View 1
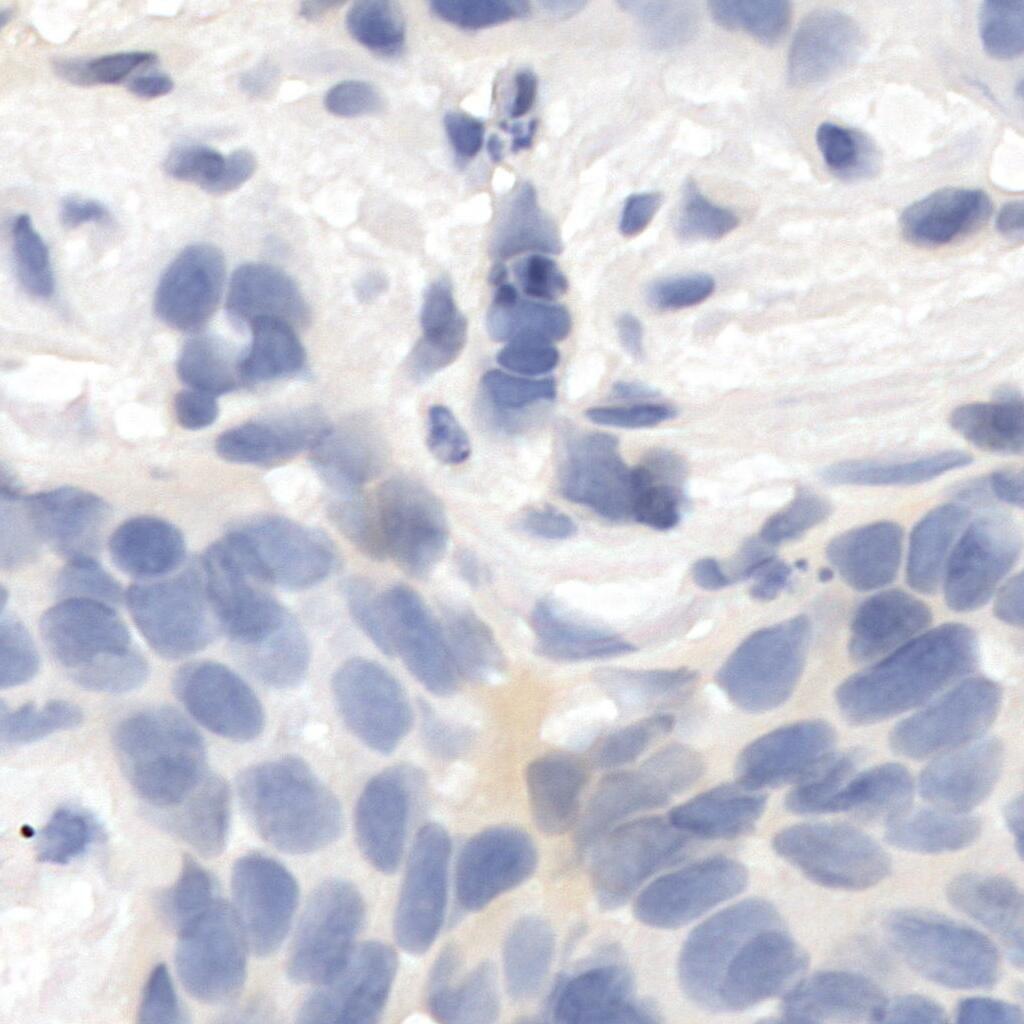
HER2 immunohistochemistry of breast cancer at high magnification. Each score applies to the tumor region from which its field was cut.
The region scores 0, which is negative.
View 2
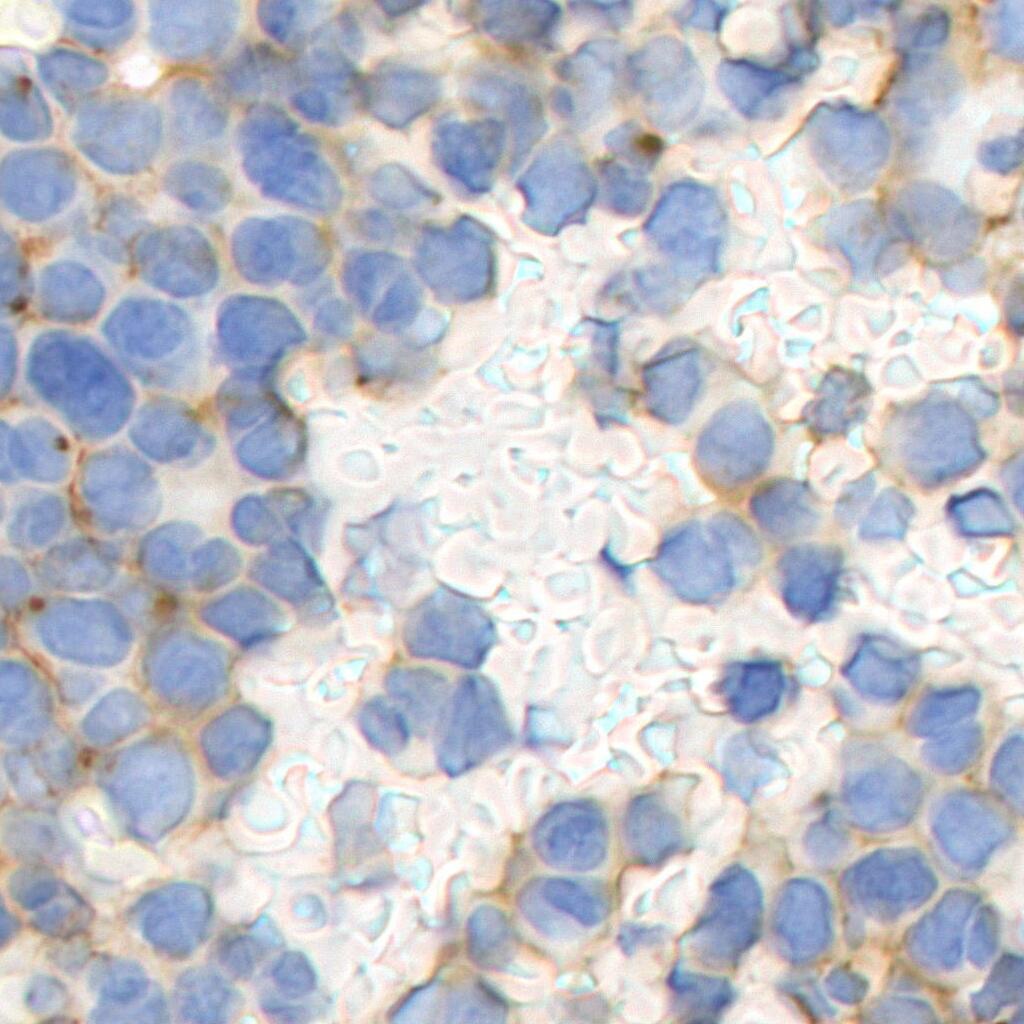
HER2 score of the region: 1+, negative. This score means faint or weak, incomplete membrane staining.
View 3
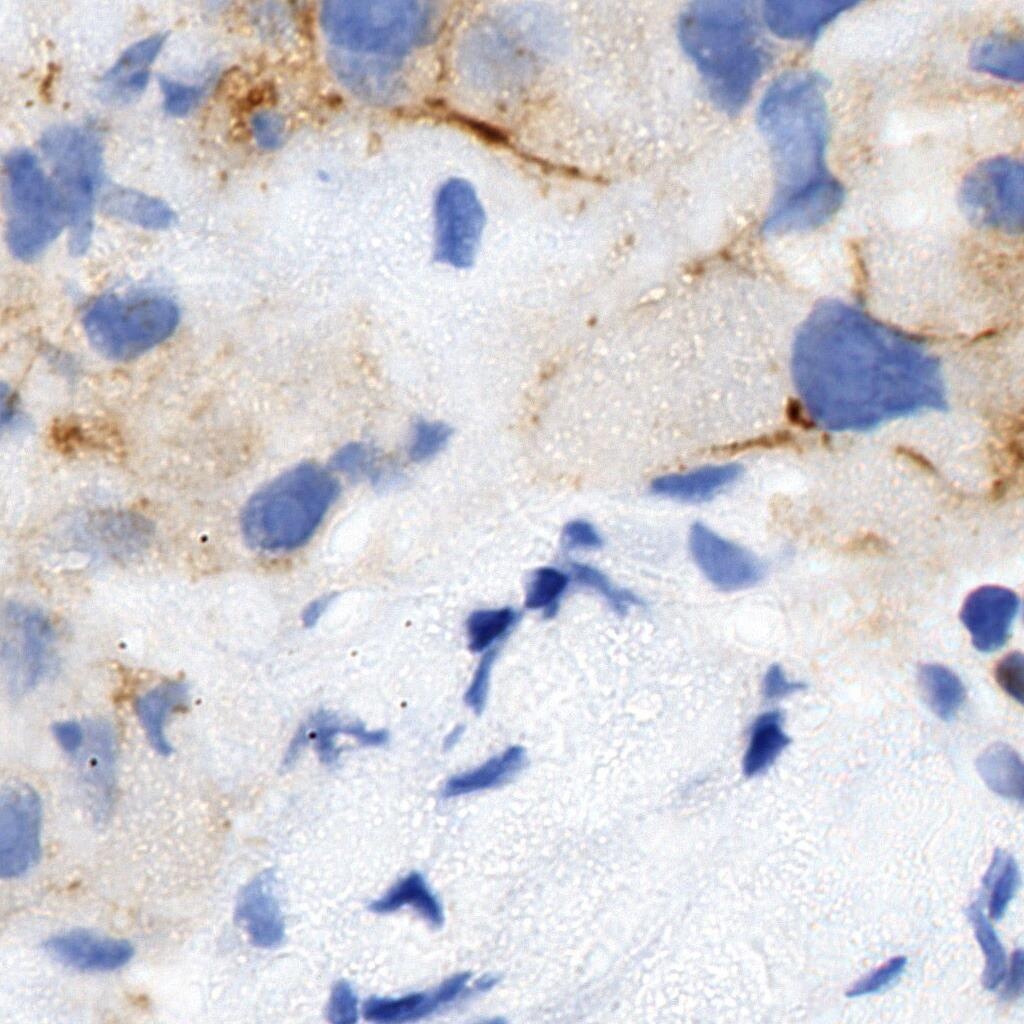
HER2 score of the region: 2+ (equivocal).